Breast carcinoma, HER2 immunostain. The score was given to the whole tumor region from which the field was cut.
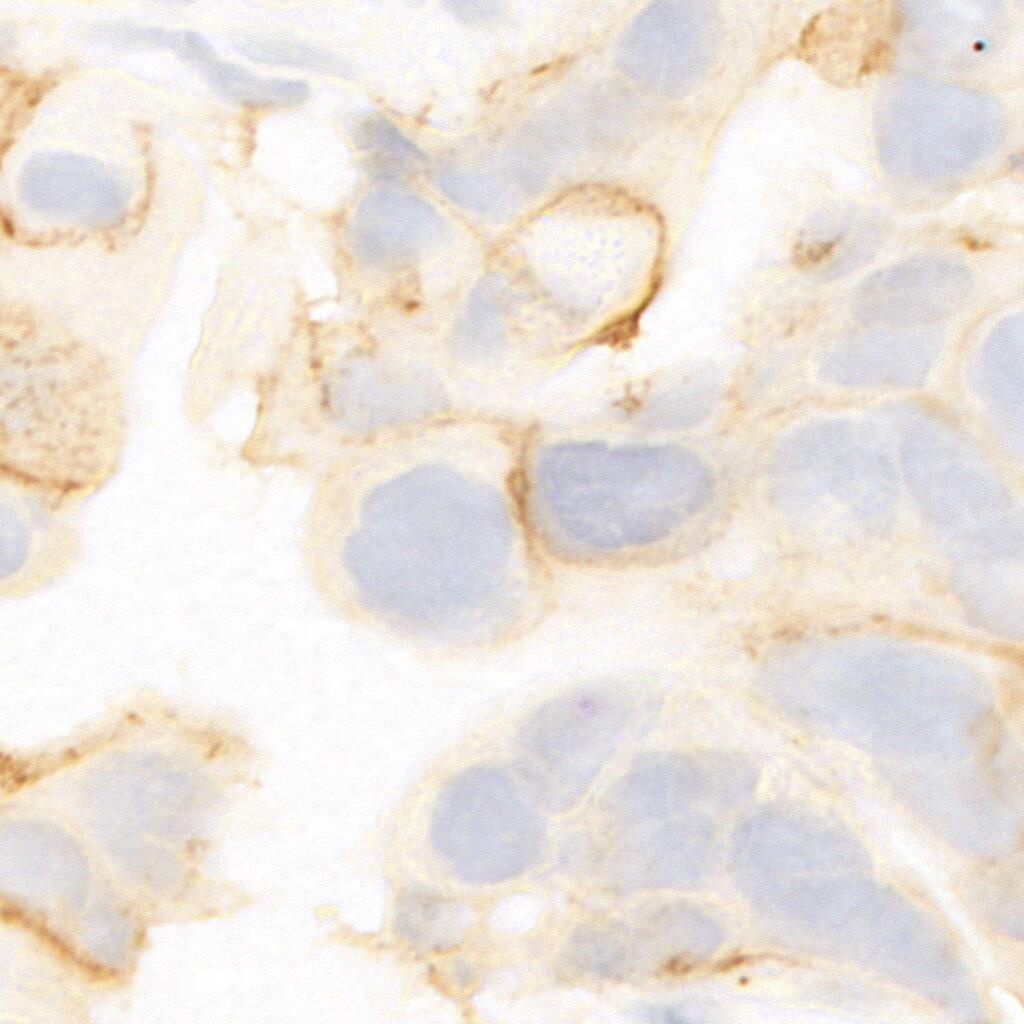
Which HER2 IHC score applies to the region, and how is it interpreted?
The region scores 1+, which is negative.